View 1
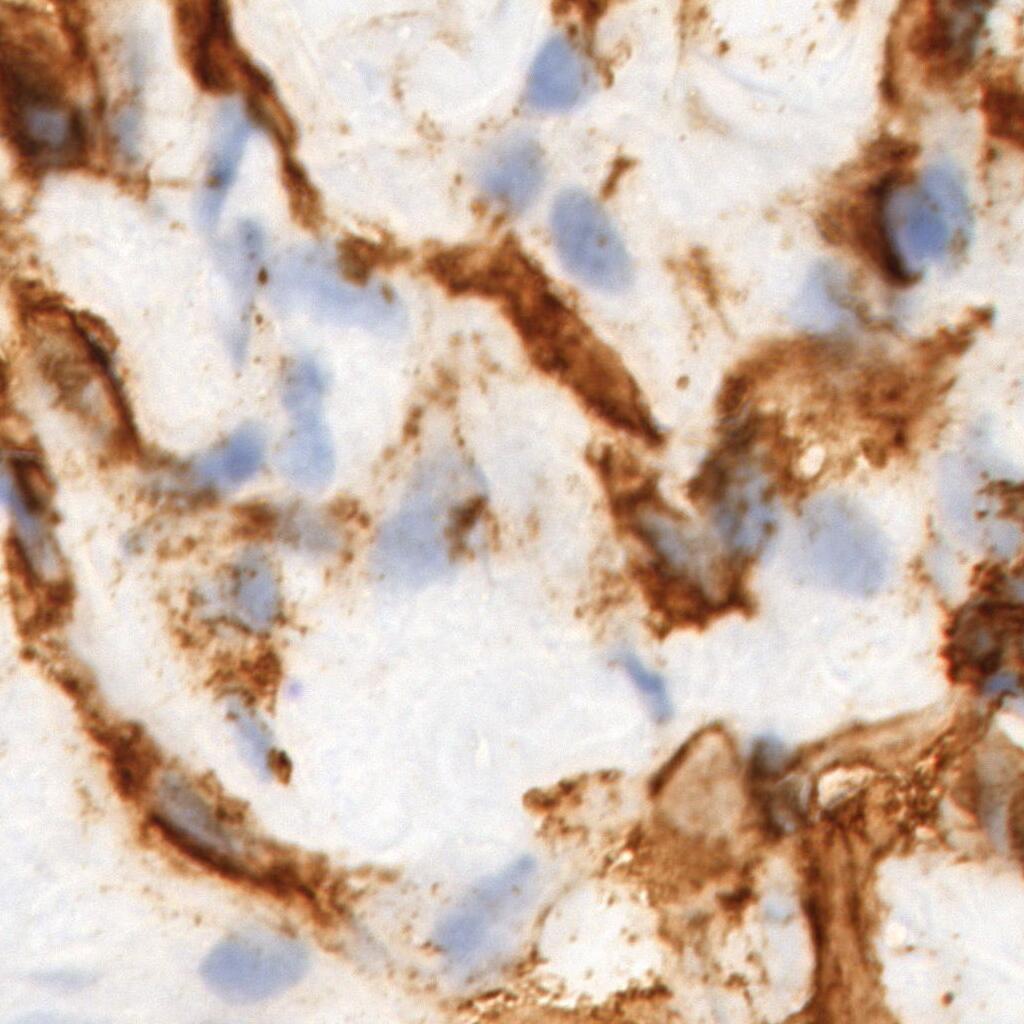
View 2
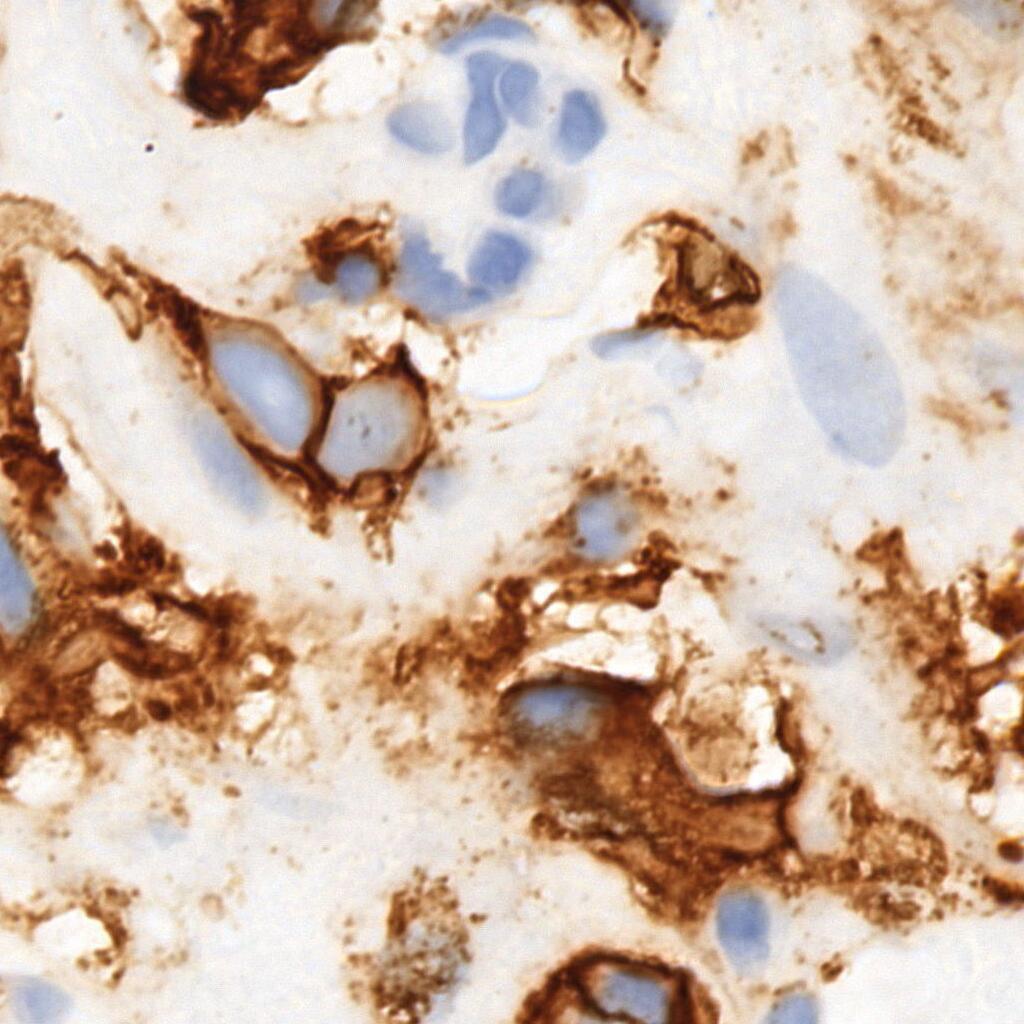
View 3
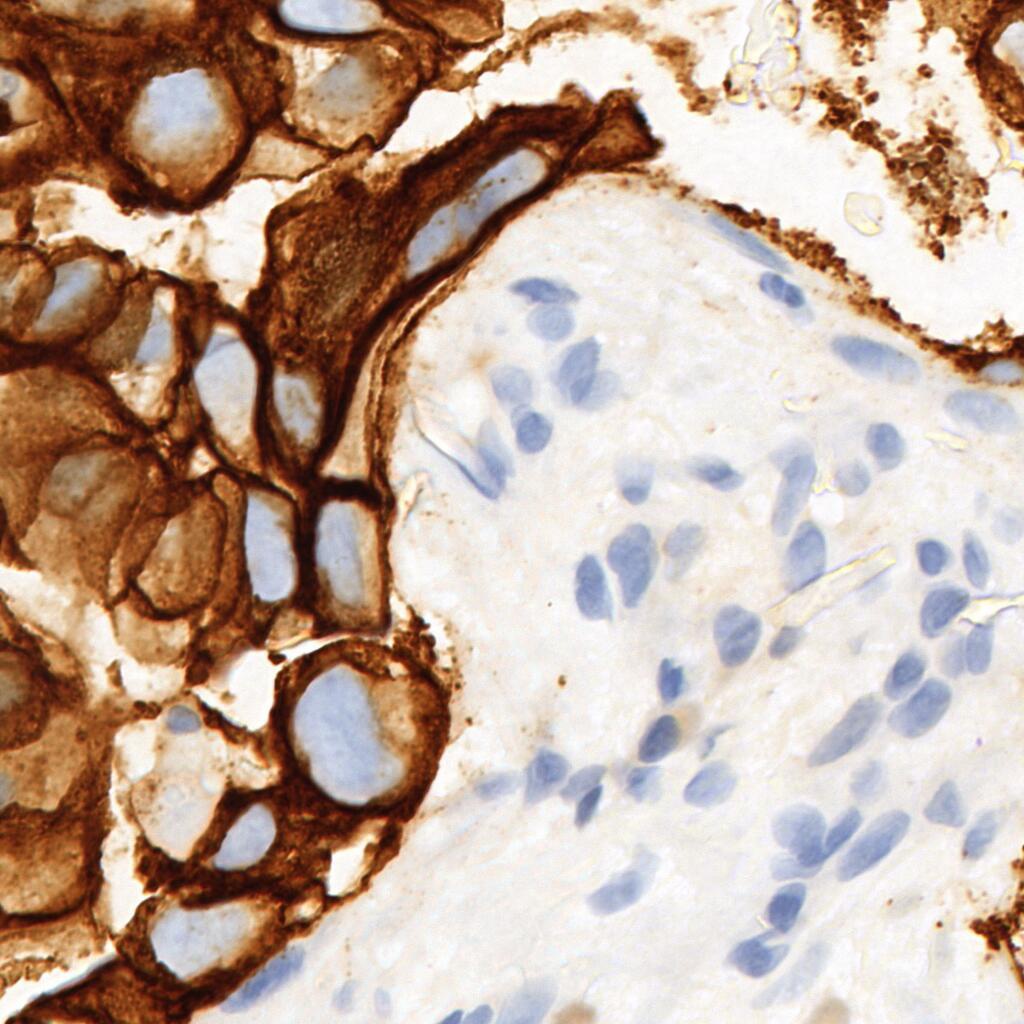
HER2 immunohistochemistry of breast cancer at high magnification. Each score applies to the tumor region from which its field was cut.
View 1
{"region_her2_score": "3+", "interpretation": "positive"}
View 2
{"region_her2_ihc_score": "3+", "interpretation": "positive"}
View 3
{"region_her2_score": "3+", "interpretation": "positive"}